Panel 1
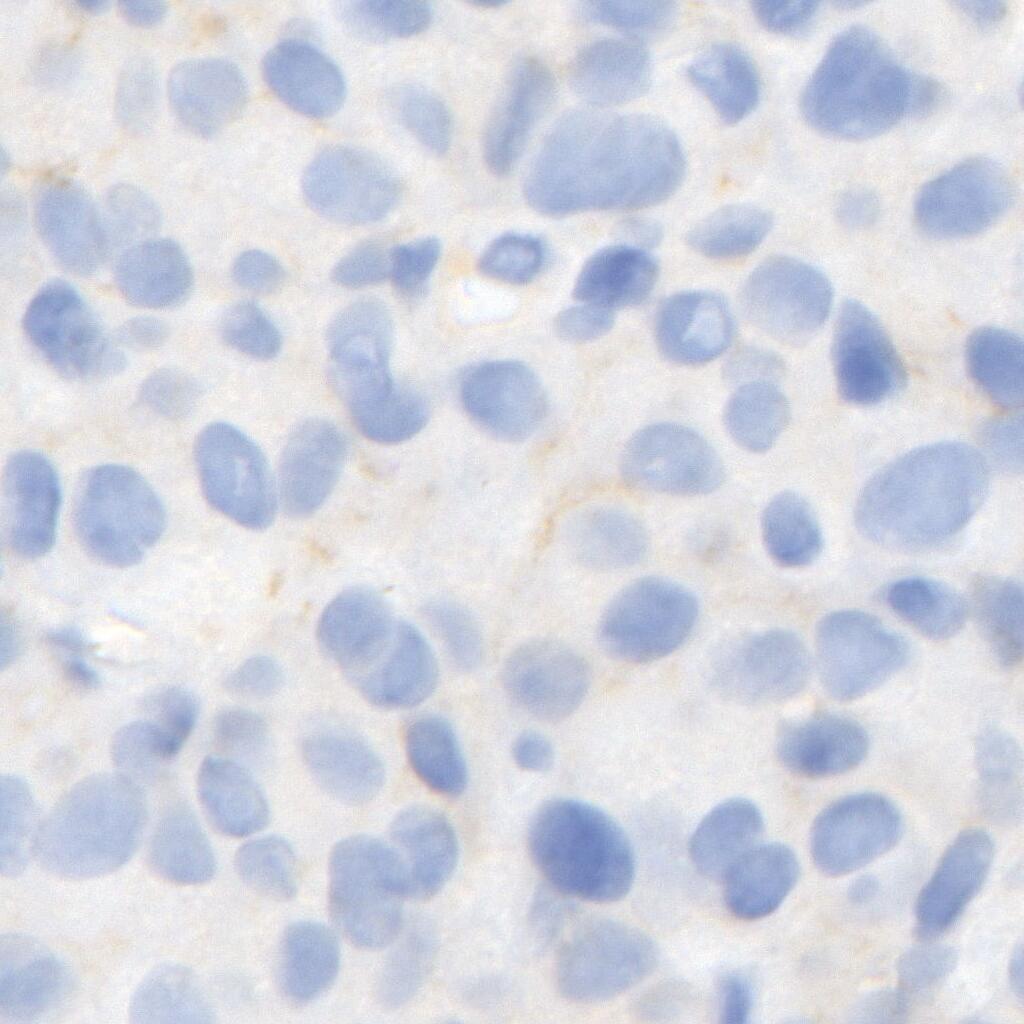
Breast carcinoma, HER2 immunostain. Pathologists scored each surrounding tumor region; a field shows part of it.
The region is negative for HER2 by immunohistochemistry (score 0).
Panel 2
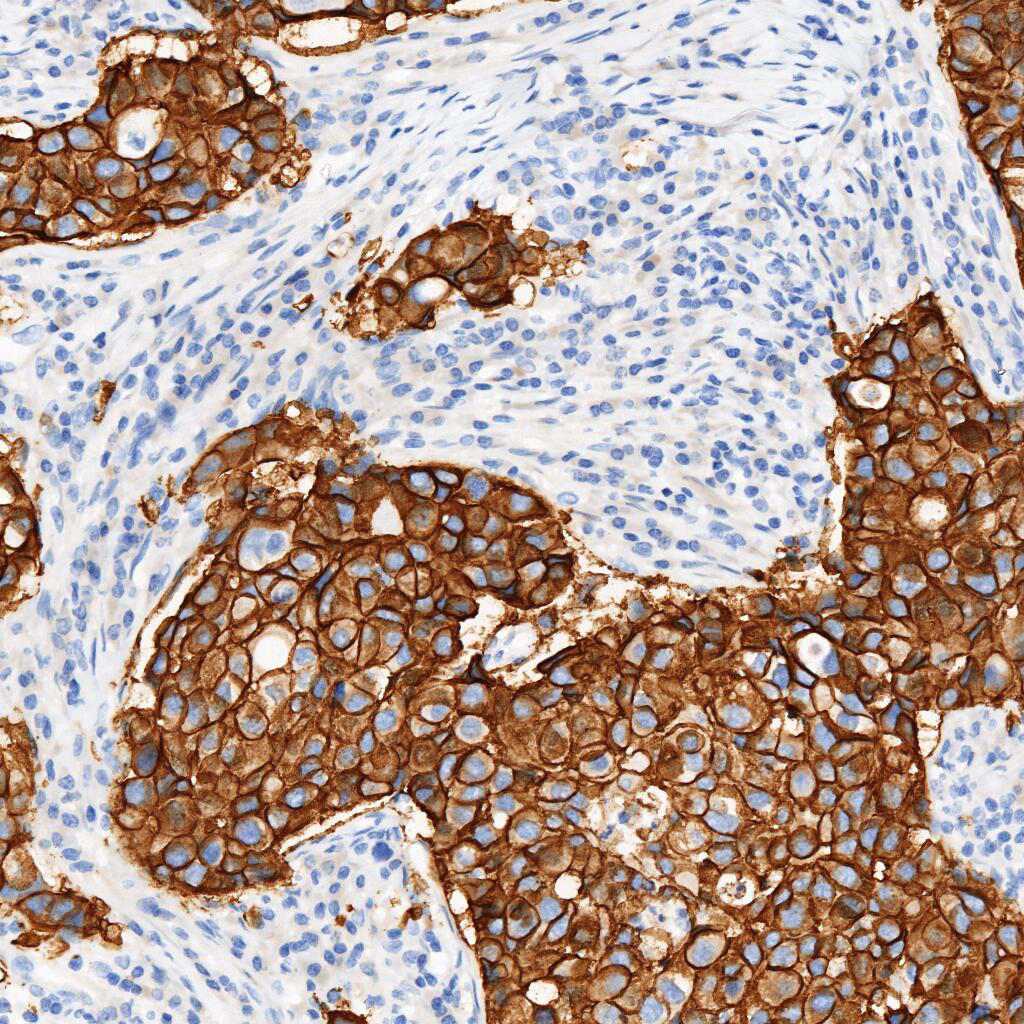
HER2 score of the region: 3+ (positive).
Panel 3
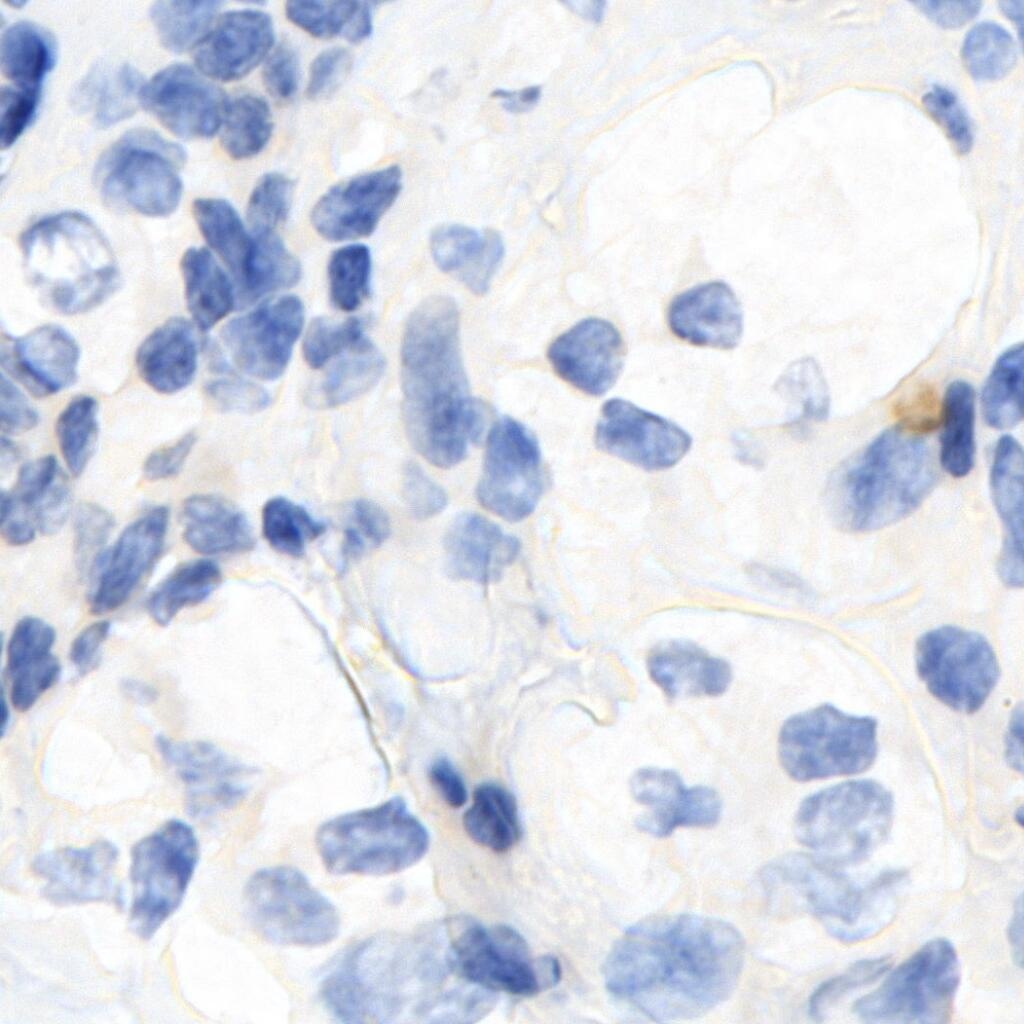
The region is negative for HER2 by immunohistochemistry (score 0).
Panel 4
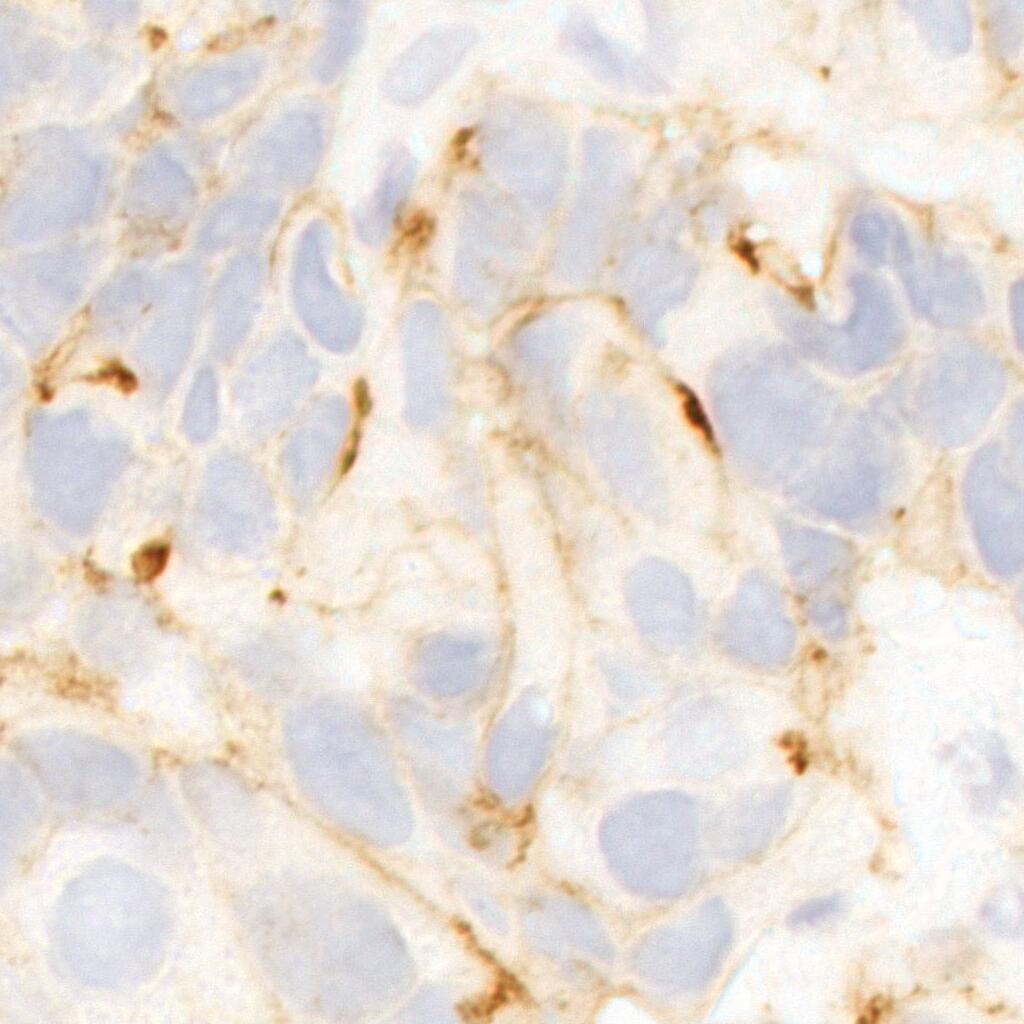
IHC score of the tumor region: 1+ (negative).